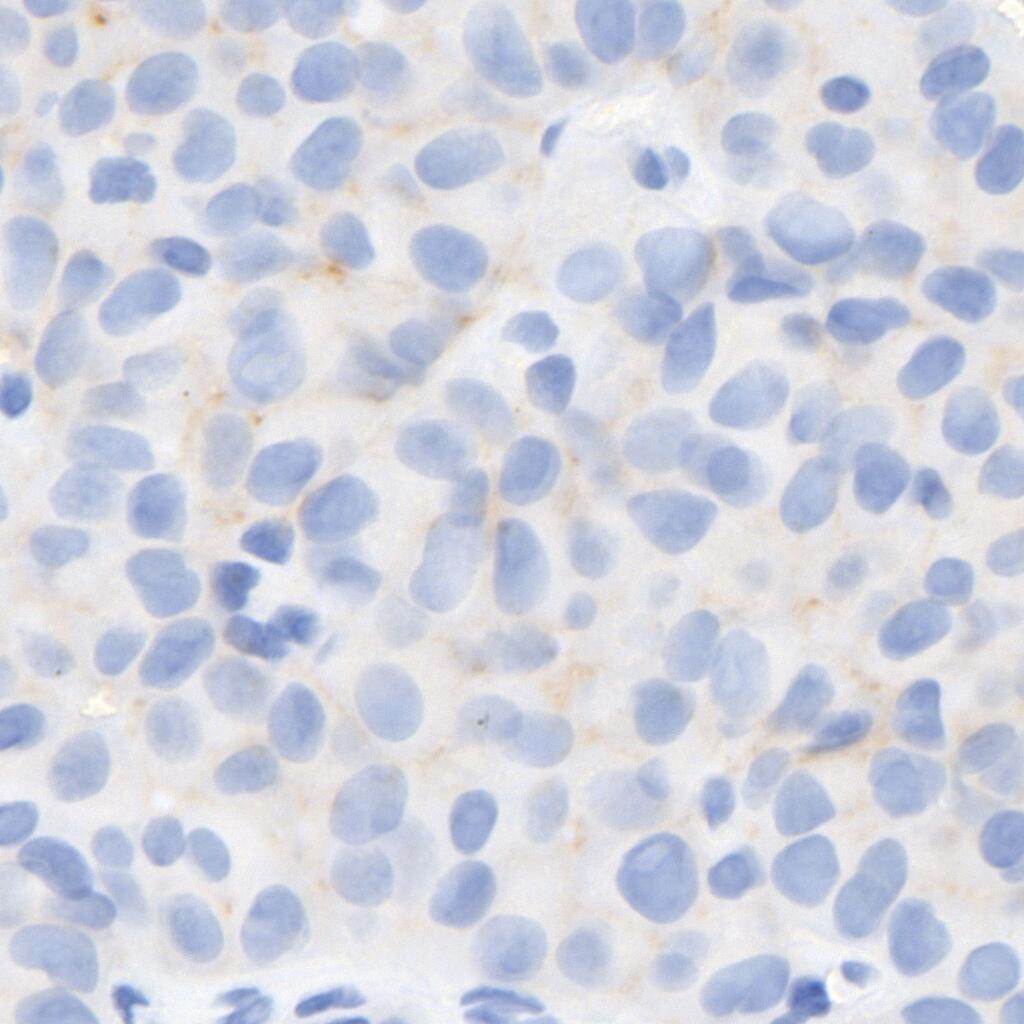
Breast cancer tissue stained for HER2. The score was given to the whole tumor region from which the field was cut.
IHC score of the tumor region: 0
Interpretation: negative